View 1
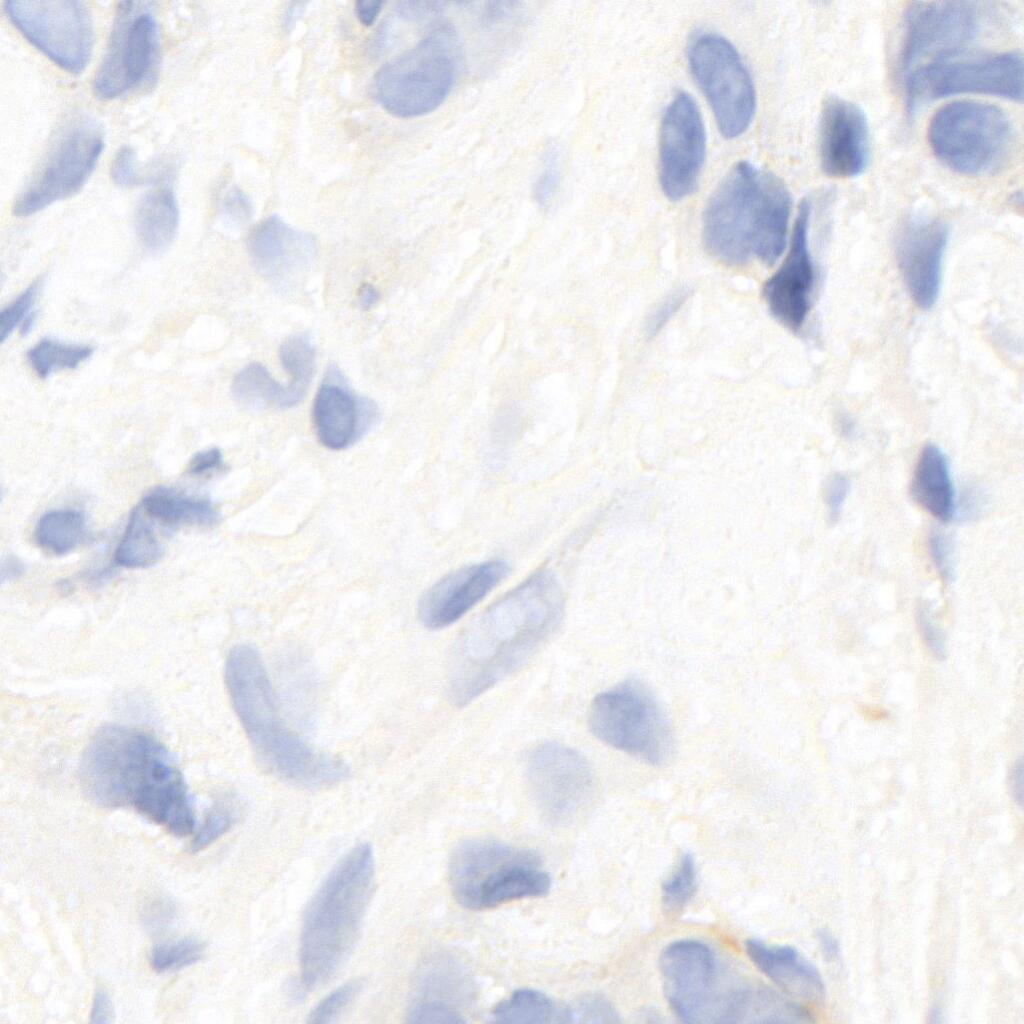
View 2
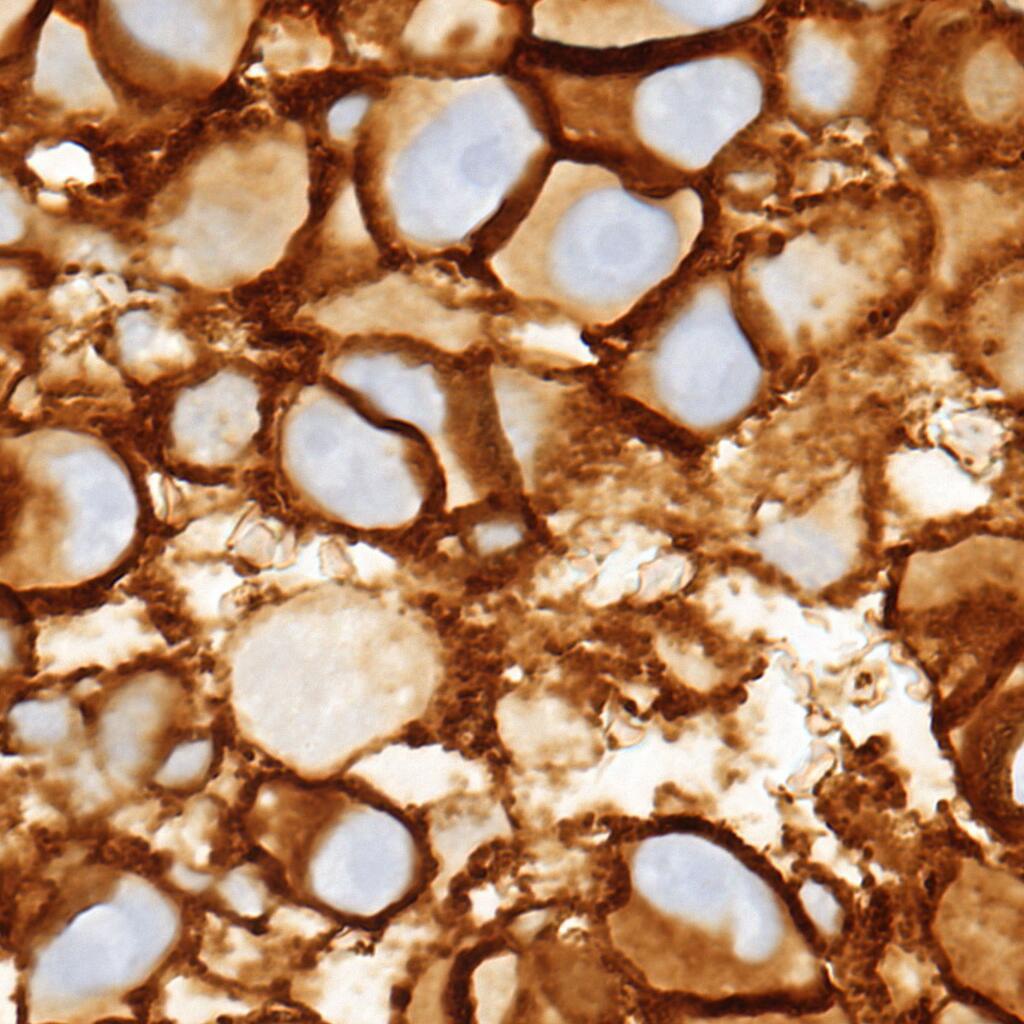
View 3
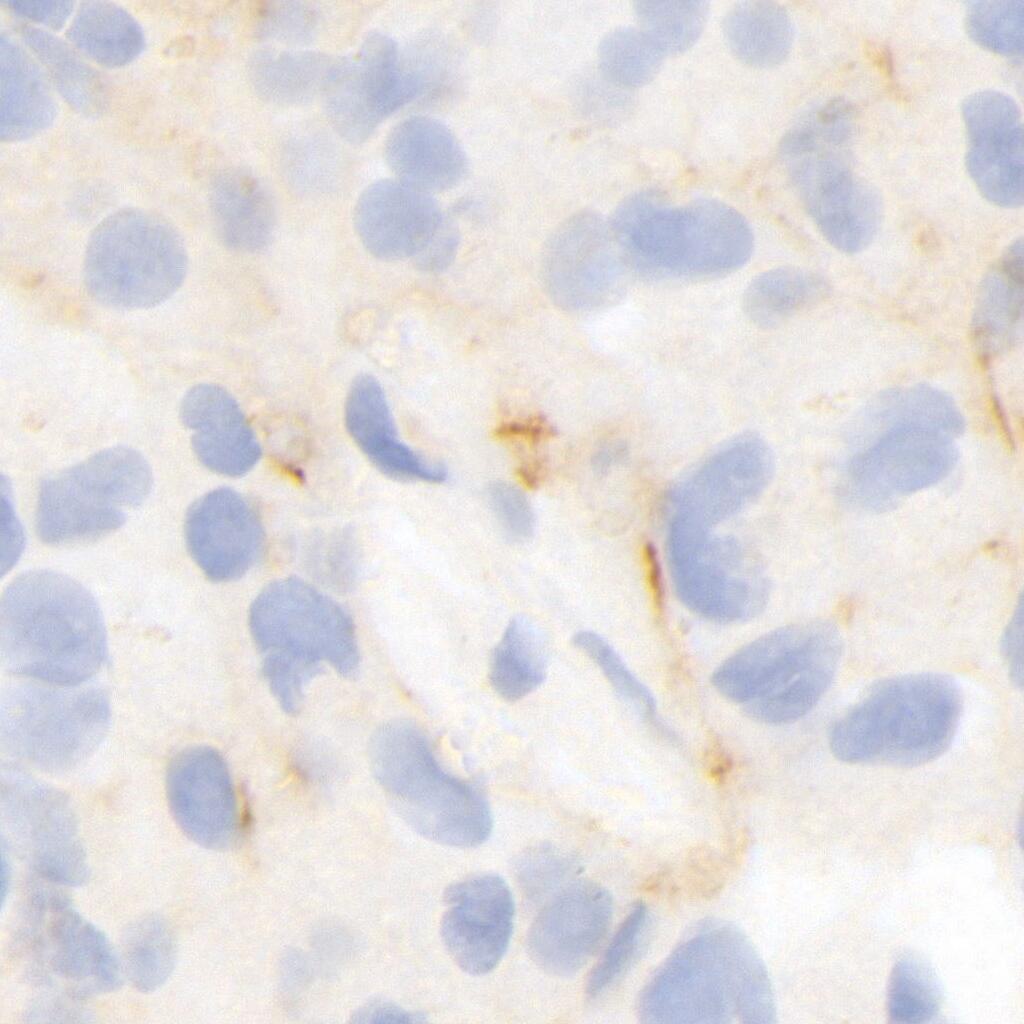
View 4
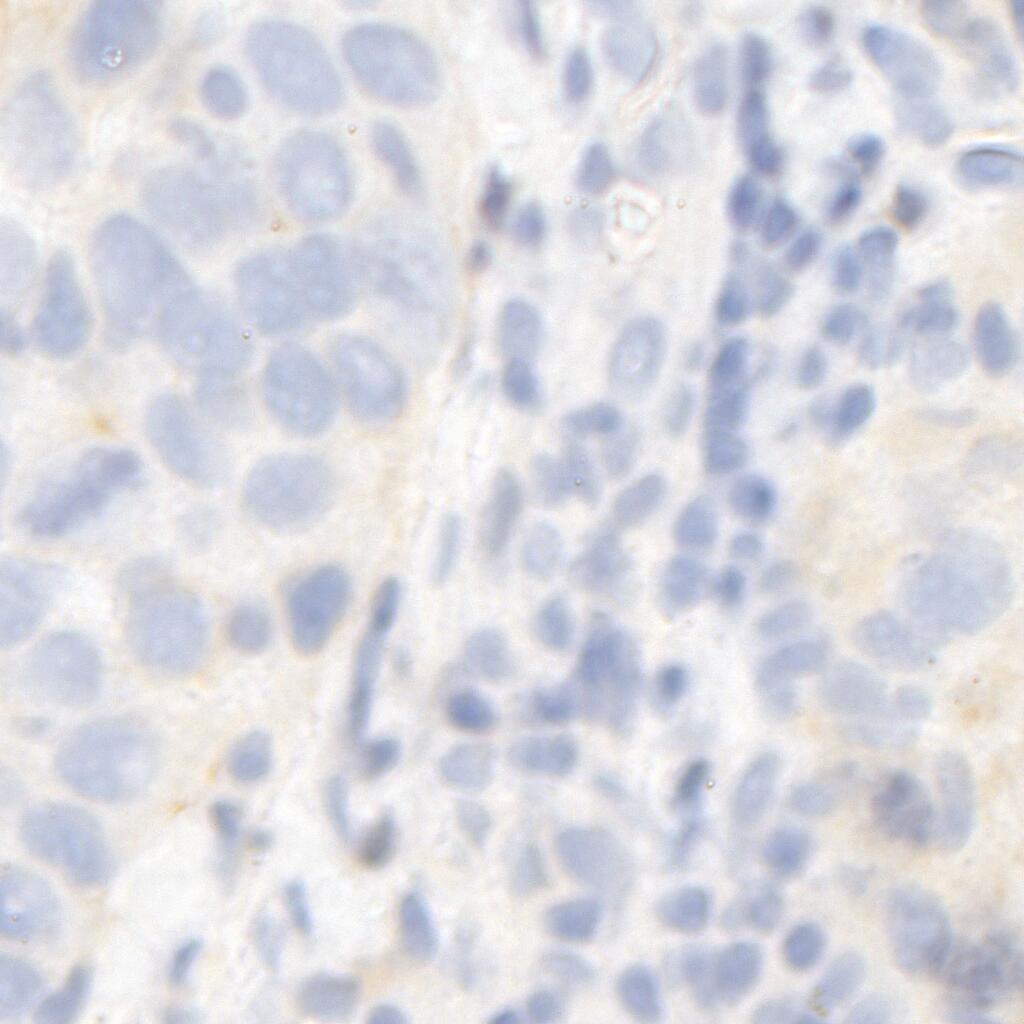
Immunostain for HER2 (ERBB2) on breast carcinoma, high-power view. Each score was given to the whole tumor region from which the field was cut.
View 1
IHC score of the tumor region: 0 (negative). A patient's HER2 score is read over the whole tumor, not one field.
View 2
HER2 score of the region: 3+, positive. This score means intense, complete circumferential membrane staining in over 10% of tumor cells.
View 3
The region is negative for HER2 by immunohistochemistry (score 1+).
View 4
HER2 score of the region: 0 (negative).